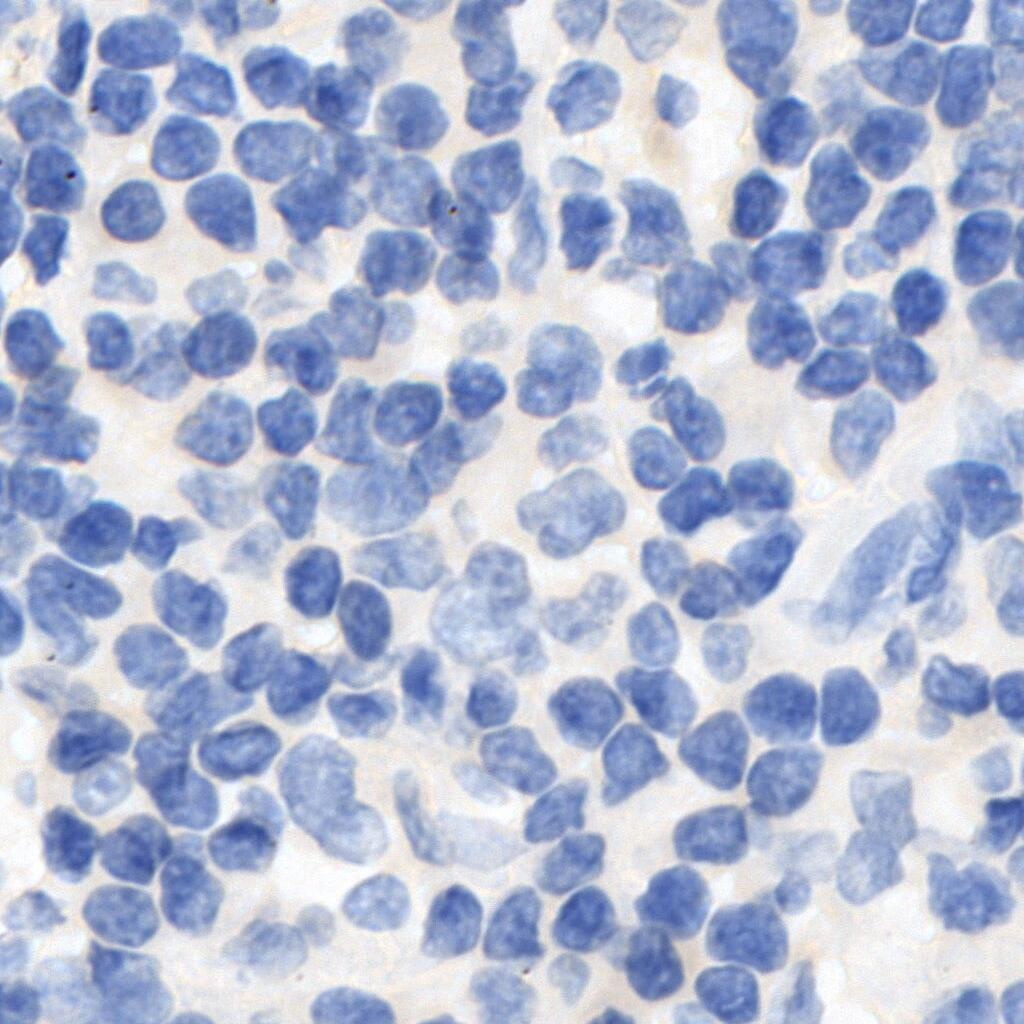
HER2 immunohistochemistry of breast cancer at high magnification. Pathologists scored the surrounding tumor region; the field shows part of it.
The region is negative for HER2 by immunohistochemistry (score 0).